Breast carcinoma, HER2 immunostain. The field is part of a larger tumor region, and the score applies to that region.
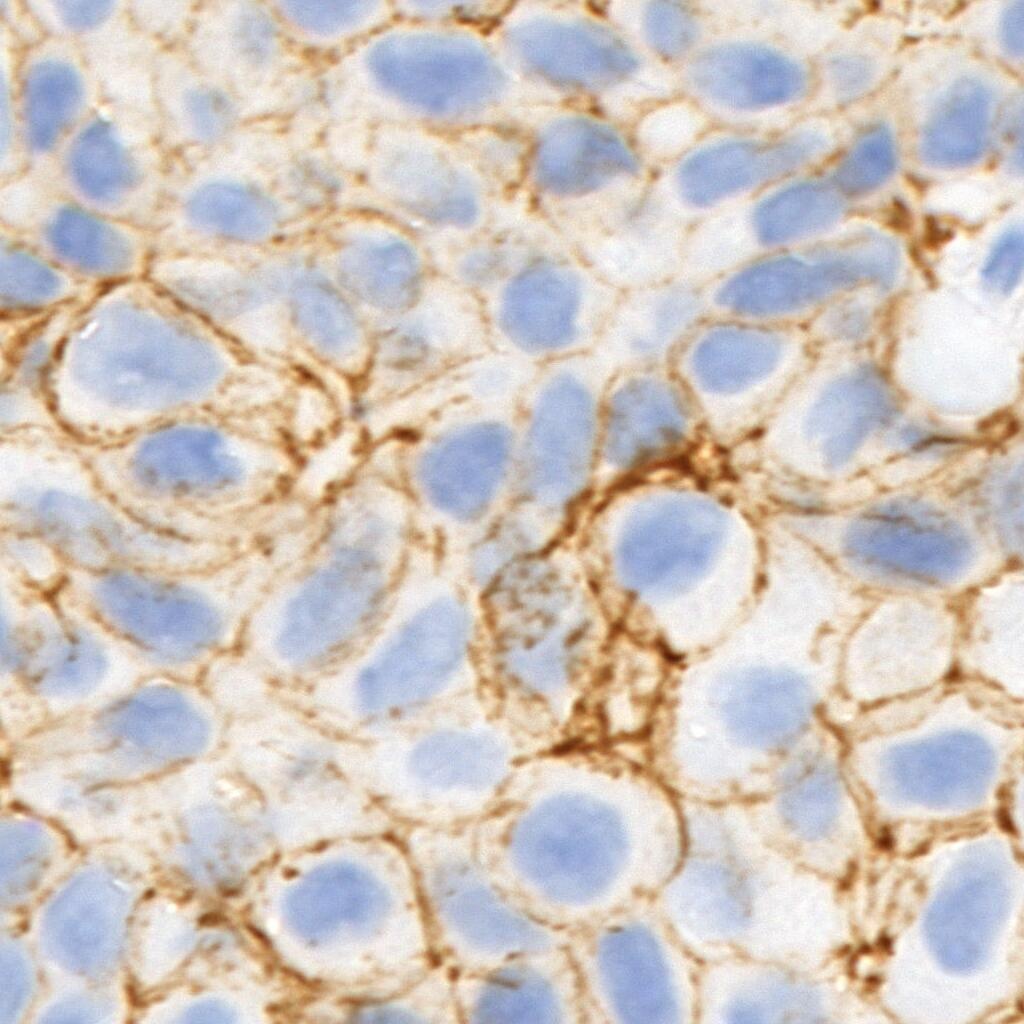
The region is equivocal for HER2 by immunohistochemistry (score 2+).